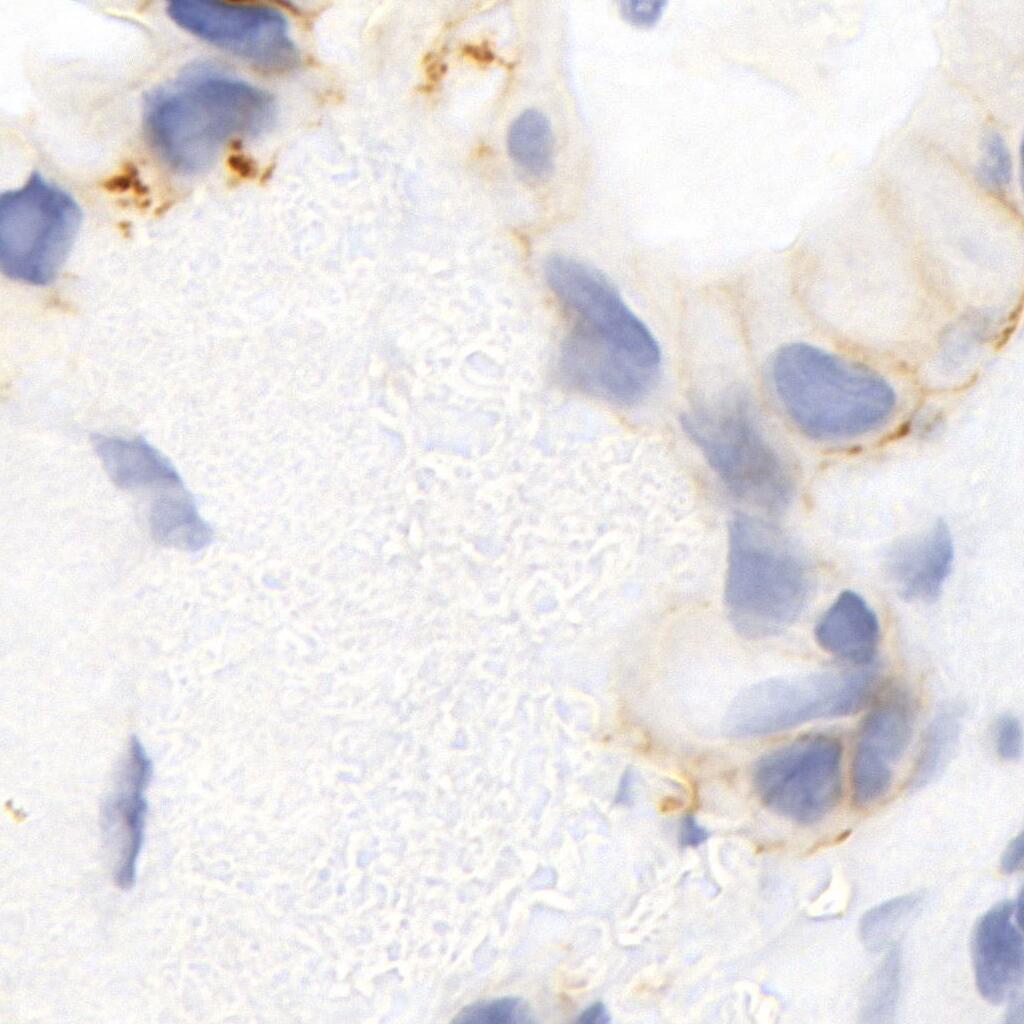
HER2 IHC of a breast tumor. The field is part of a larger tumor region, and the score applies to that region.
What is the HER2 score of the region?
The region scores 1+, which is negative.